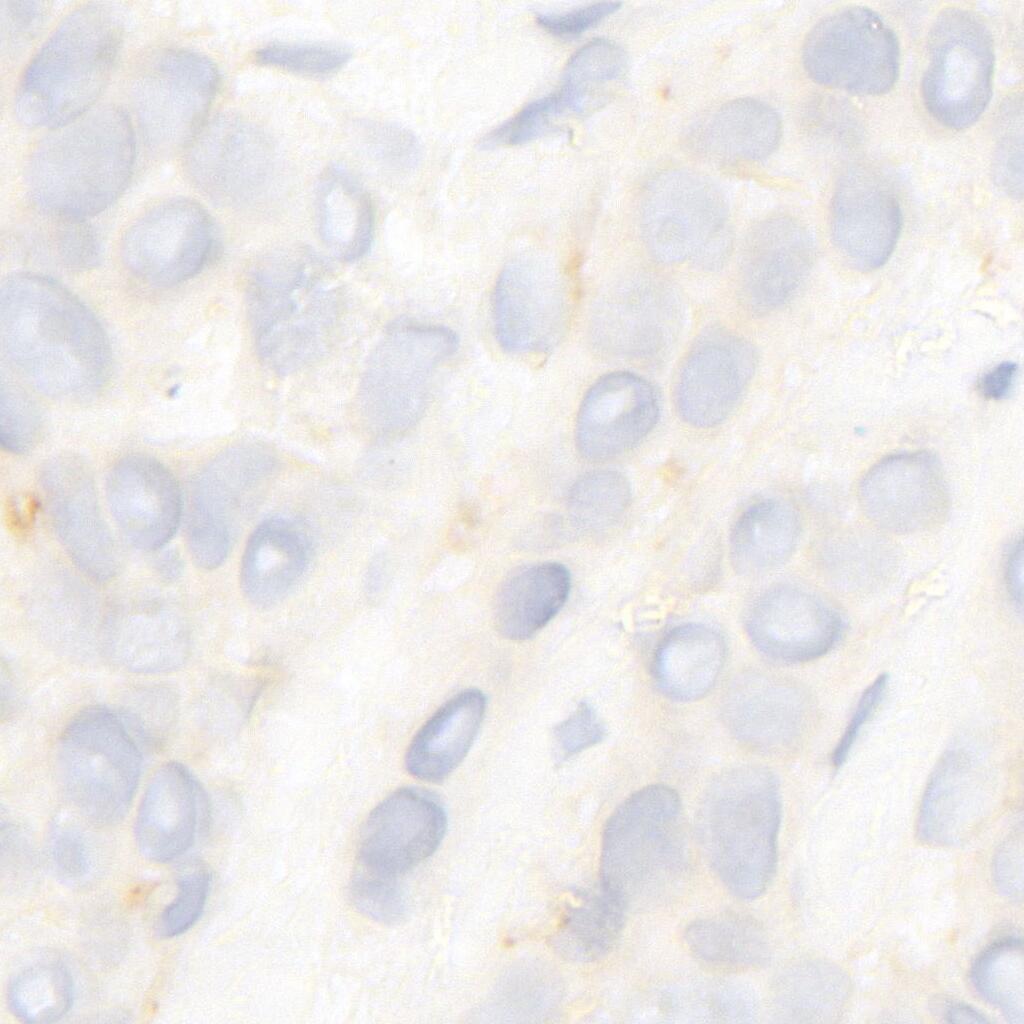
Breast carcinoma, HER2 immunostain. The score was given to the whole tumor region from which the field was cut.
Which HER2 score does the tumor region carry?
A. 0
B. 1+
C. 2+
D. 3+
A. 0